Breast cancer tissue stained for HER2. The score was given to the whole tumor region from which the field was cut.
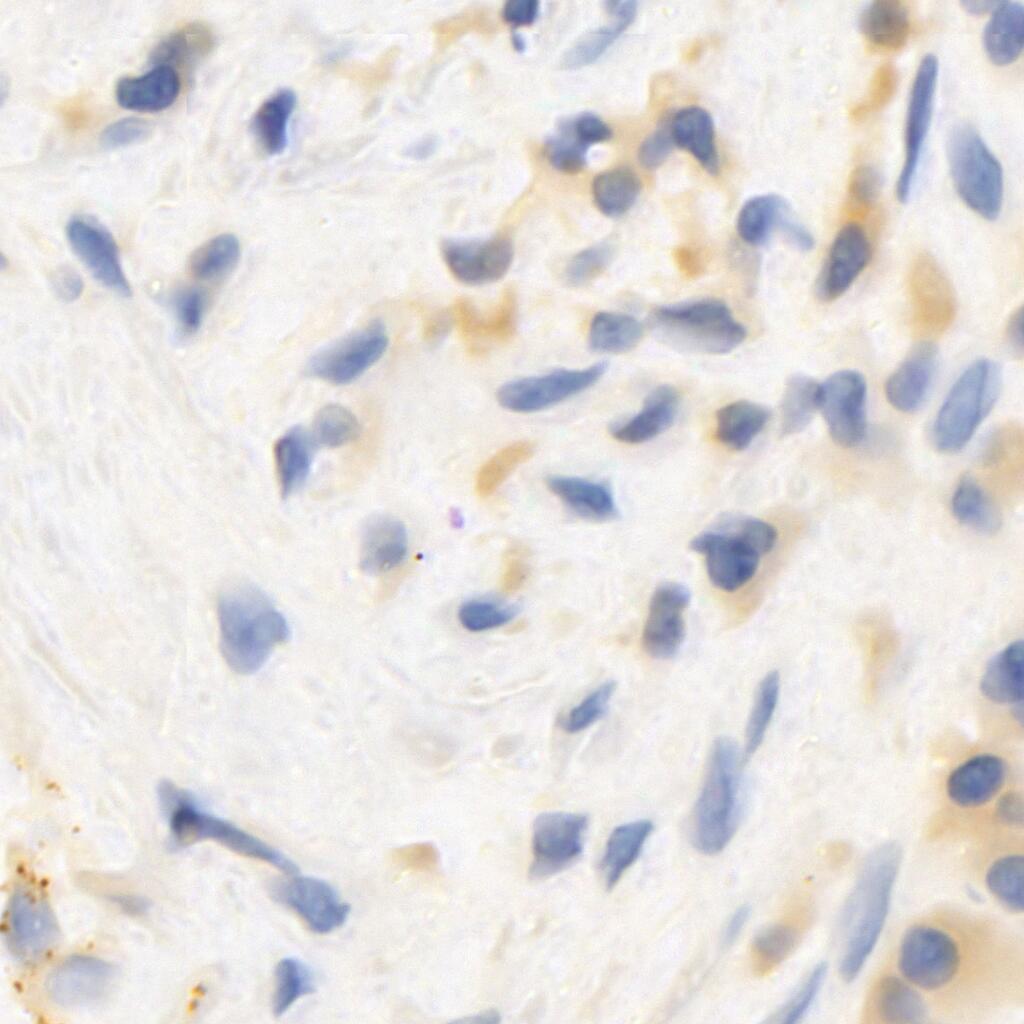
IHC score of the tumor region: 1+
Interpretation: negative